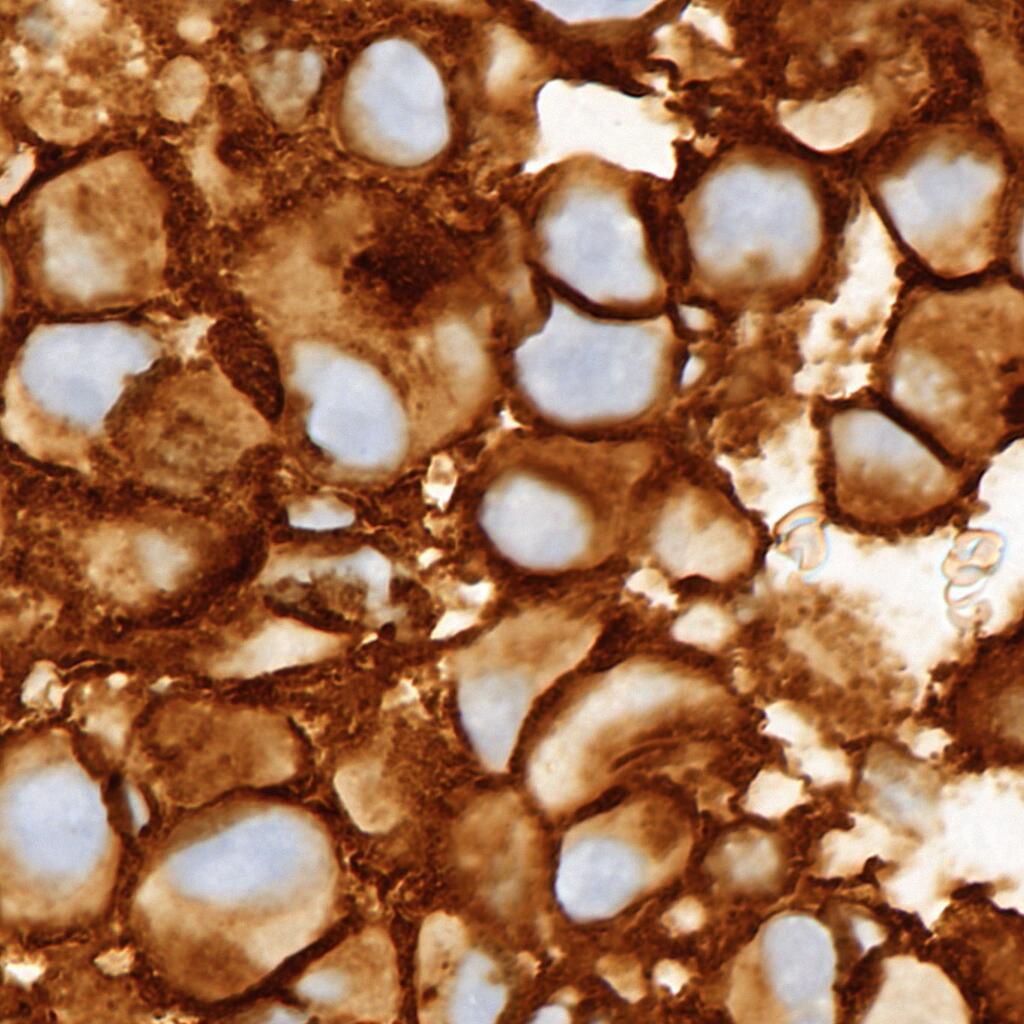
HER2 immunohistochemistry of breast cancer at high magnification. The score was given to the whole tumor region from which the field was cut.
IHC score of the tumor region: 3+
Interpretation: positive